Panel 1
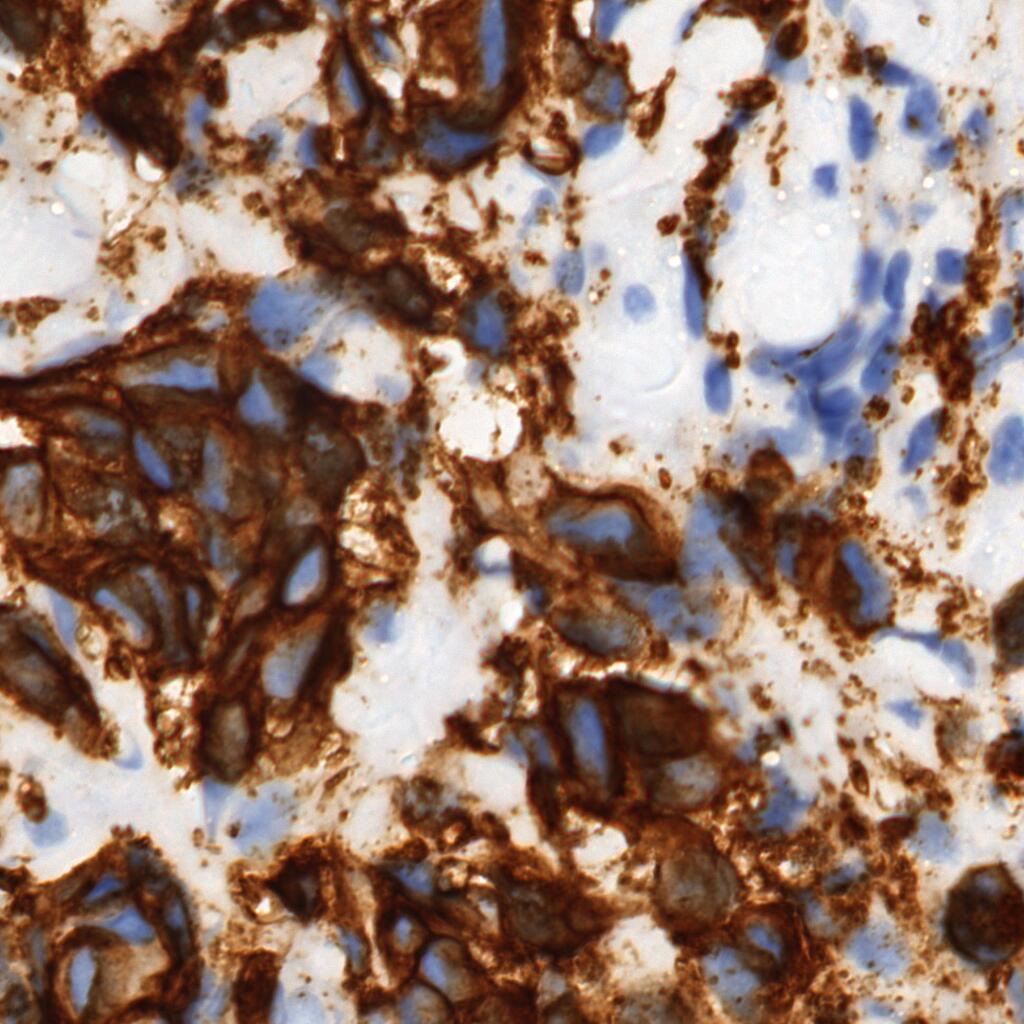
Breast cancer tissue stained for HER2.
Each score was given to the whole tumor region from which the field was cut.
Region's HER2 IHC score: 3+
Interpretation: positive
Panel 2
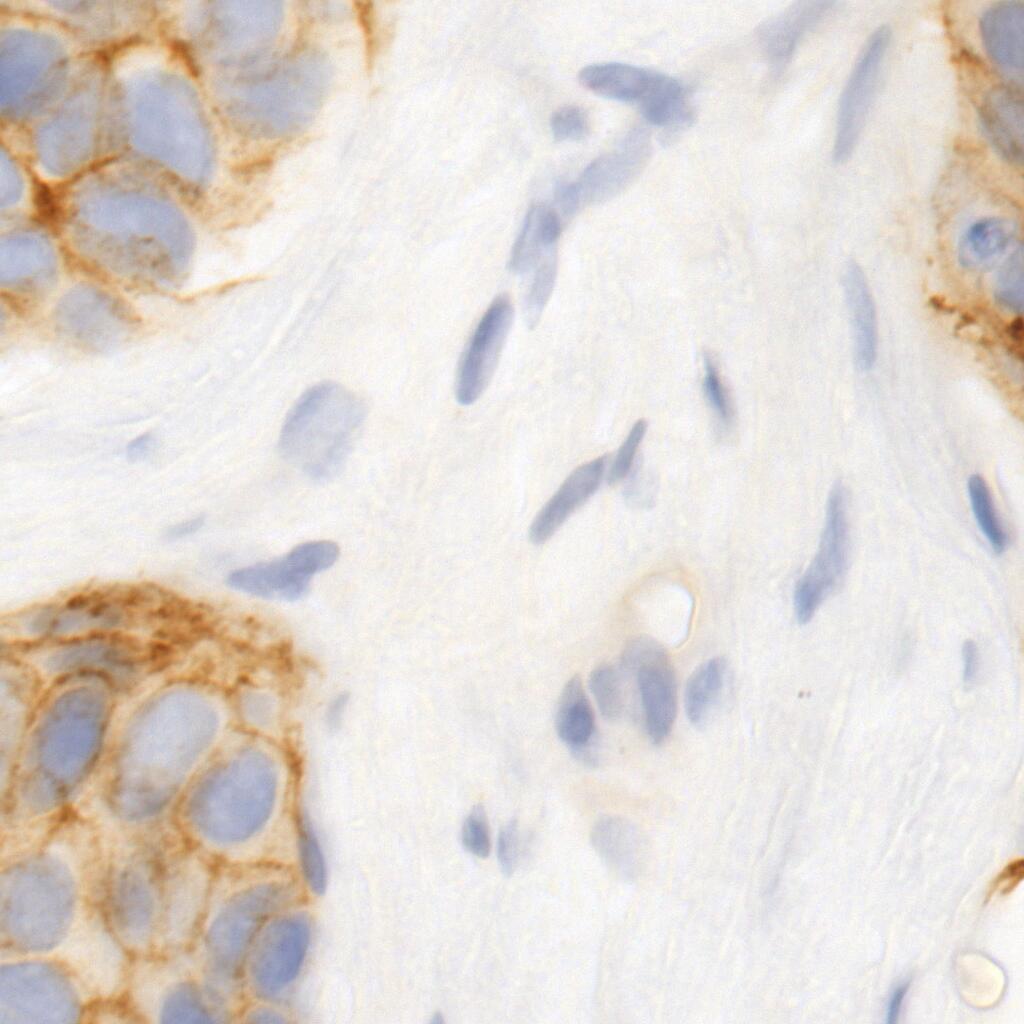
Region's HER2 IHC score: 1+
Interpretation: negative
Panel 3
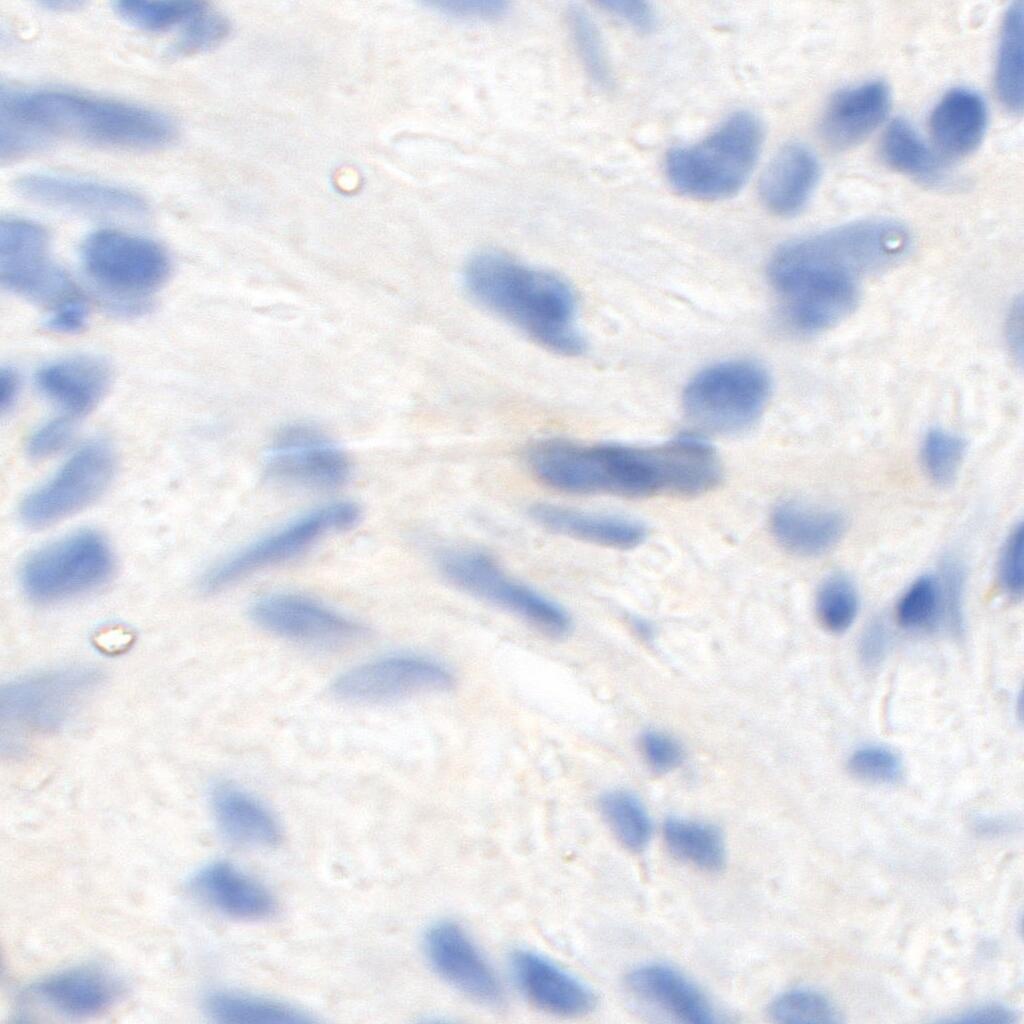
IHC score of the tumor region: 0
Interpretation: negative
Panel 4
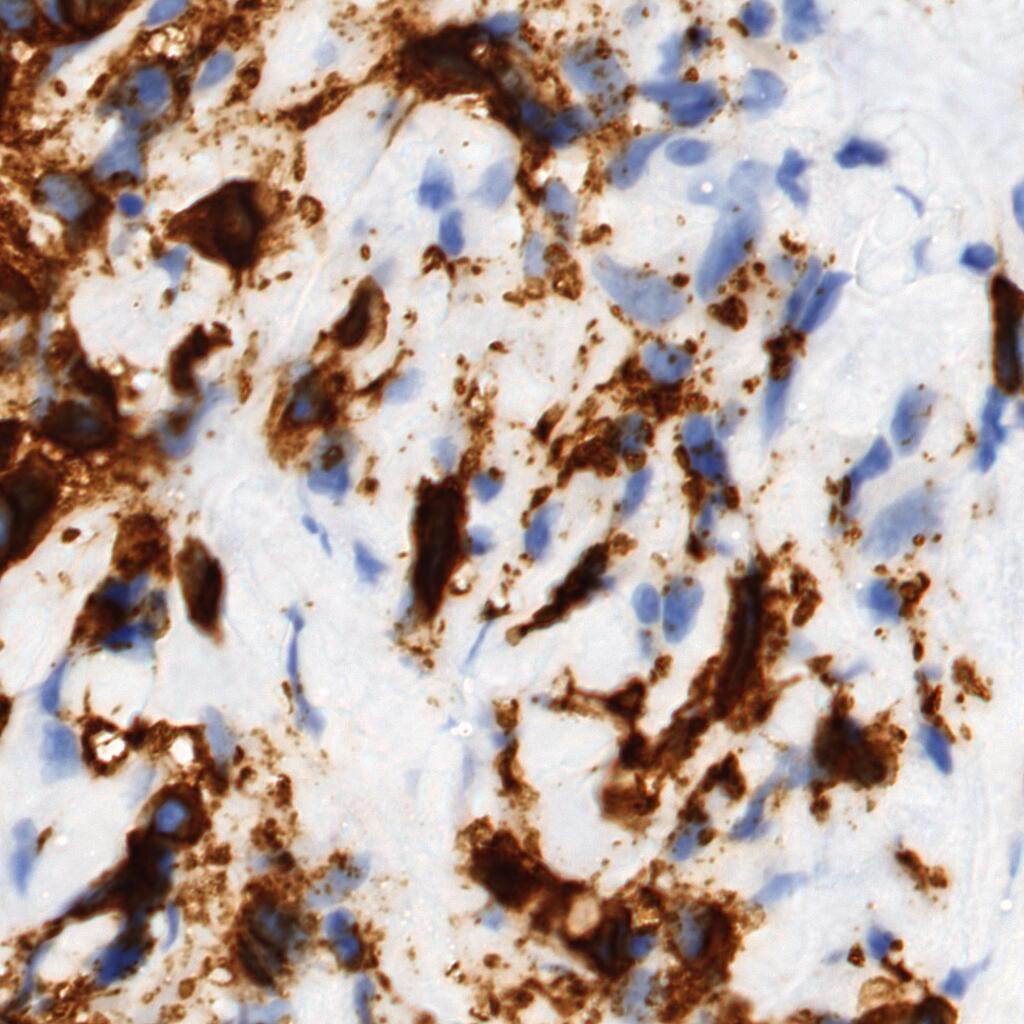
HER2 score of the region: 3+
Interpretation: positive